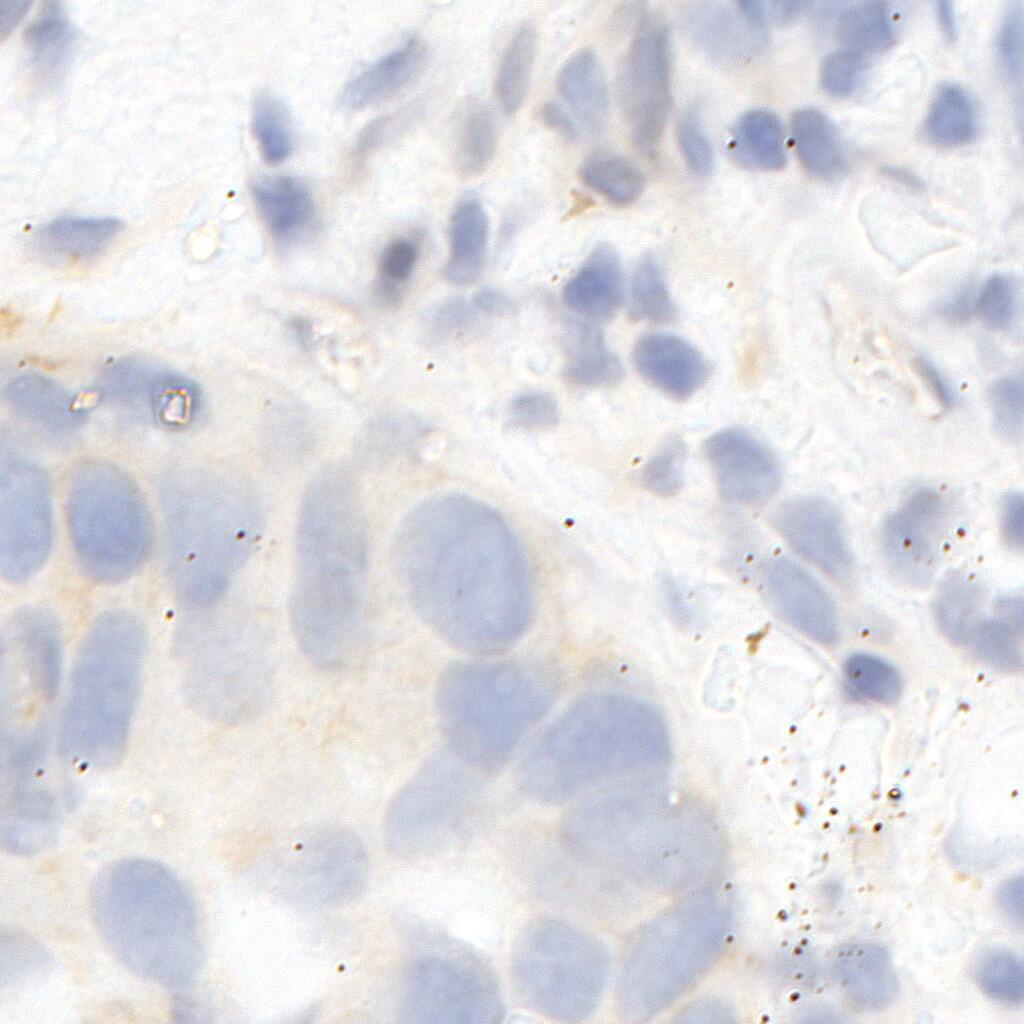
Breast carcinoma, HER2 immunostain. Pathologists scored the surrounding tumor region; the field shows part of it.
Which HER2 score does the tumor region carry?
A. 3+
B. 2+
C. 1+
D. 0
D. 0